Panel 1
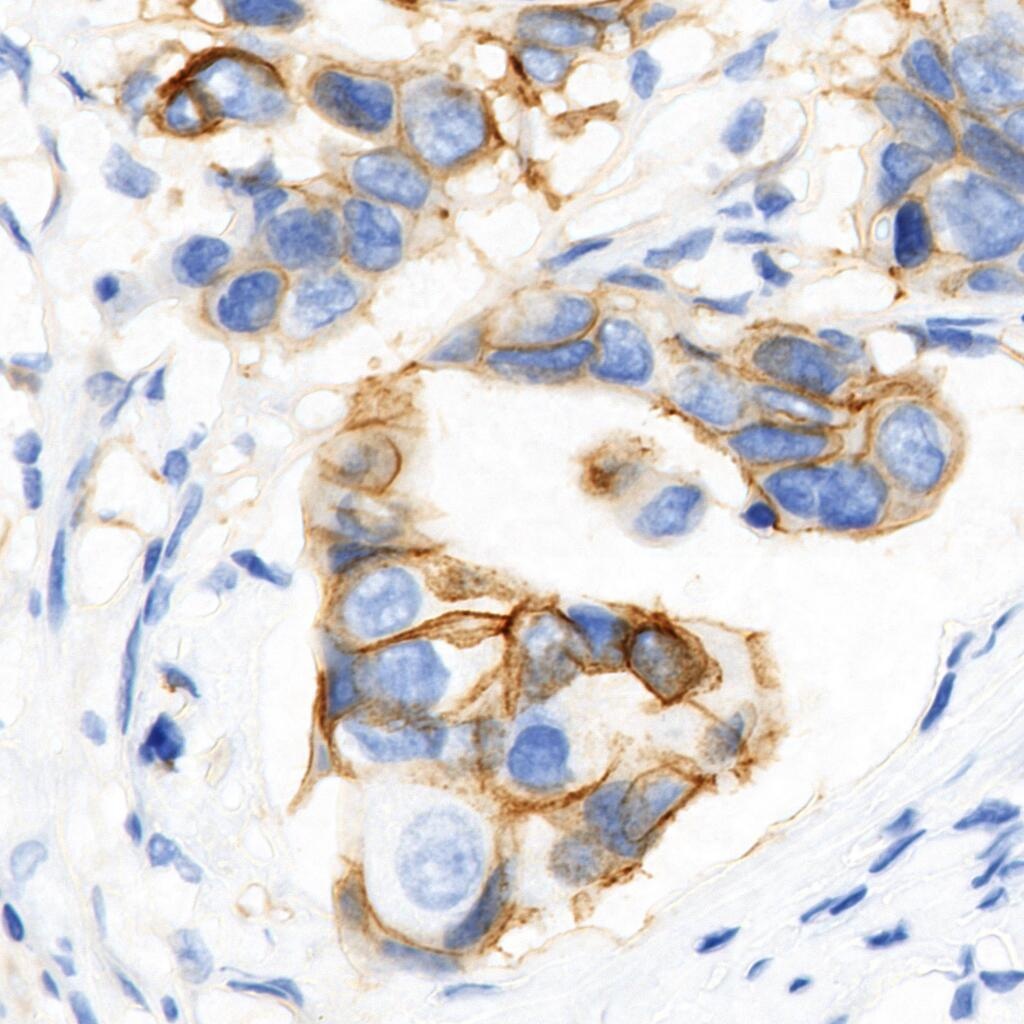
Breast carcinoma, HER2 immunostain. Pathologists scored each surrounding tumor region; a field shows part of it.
{"region_her2_ihc_score": "2+", "interpretation": "equivocal"}
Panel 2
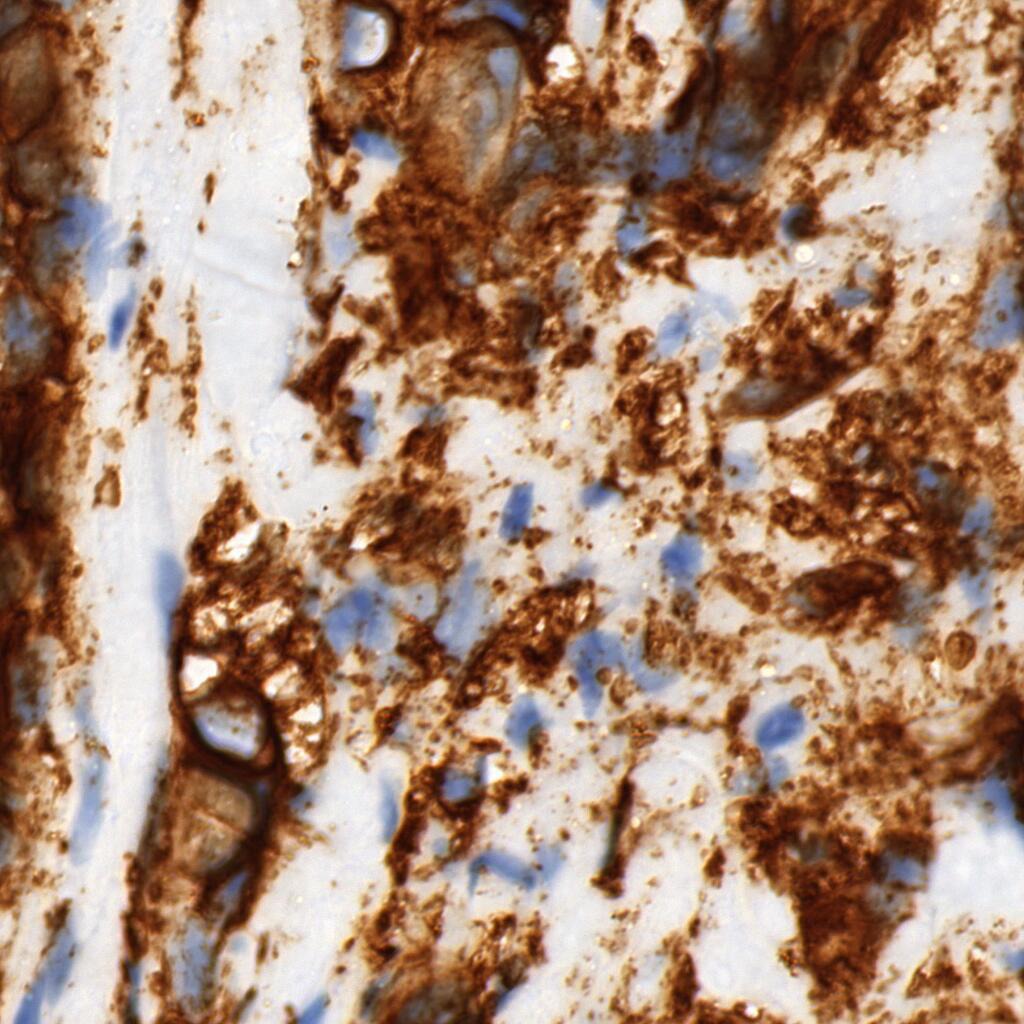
{"region_her2_ihc_score": "3+", "interpretation": "positive"}
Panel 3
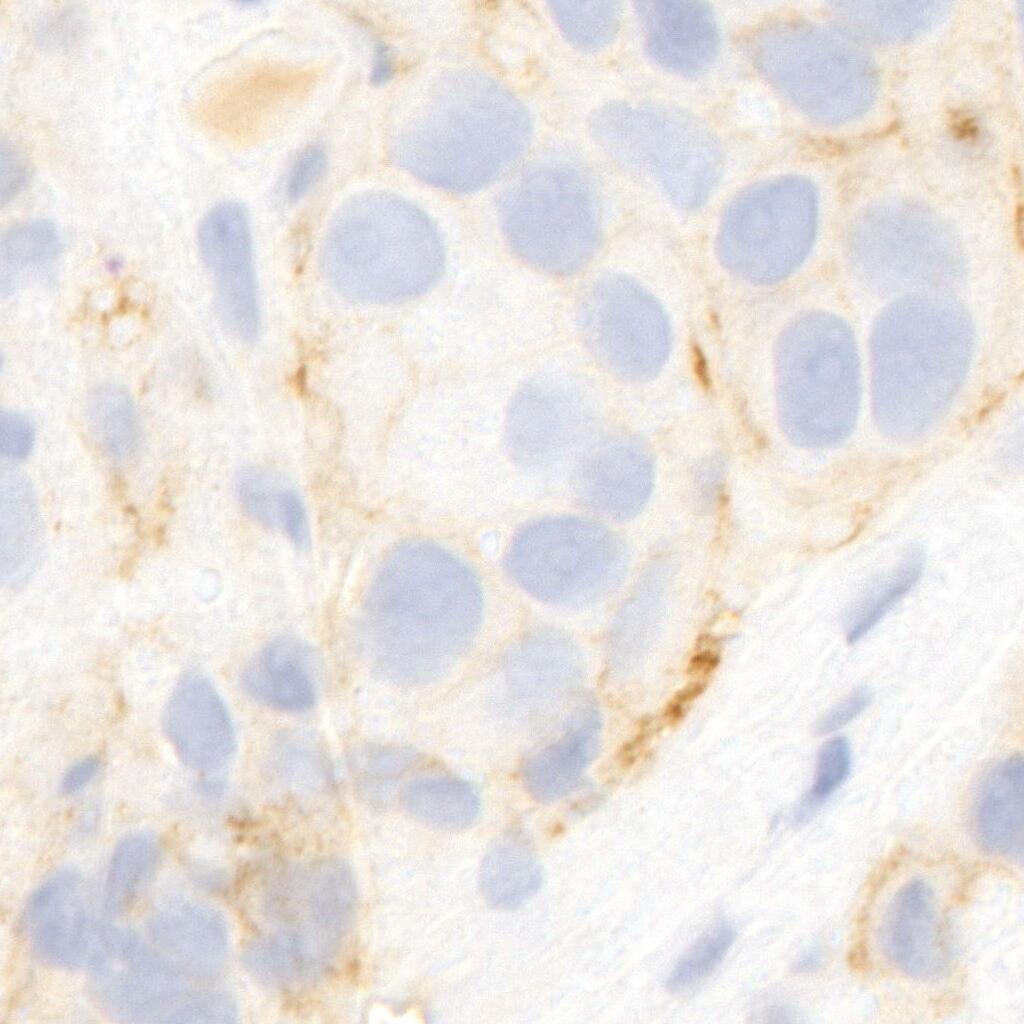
{"region_her2_ihc_score": "1+", "interpretation": "negative"}